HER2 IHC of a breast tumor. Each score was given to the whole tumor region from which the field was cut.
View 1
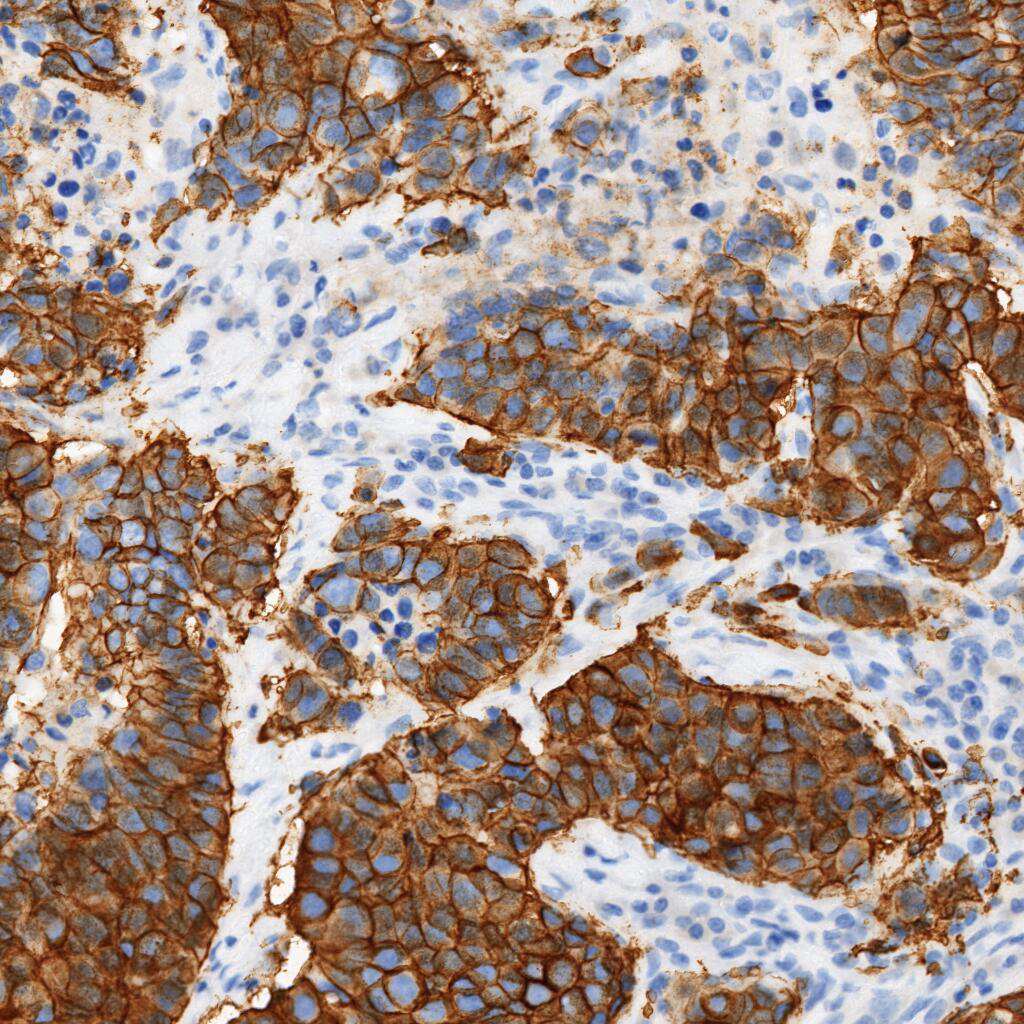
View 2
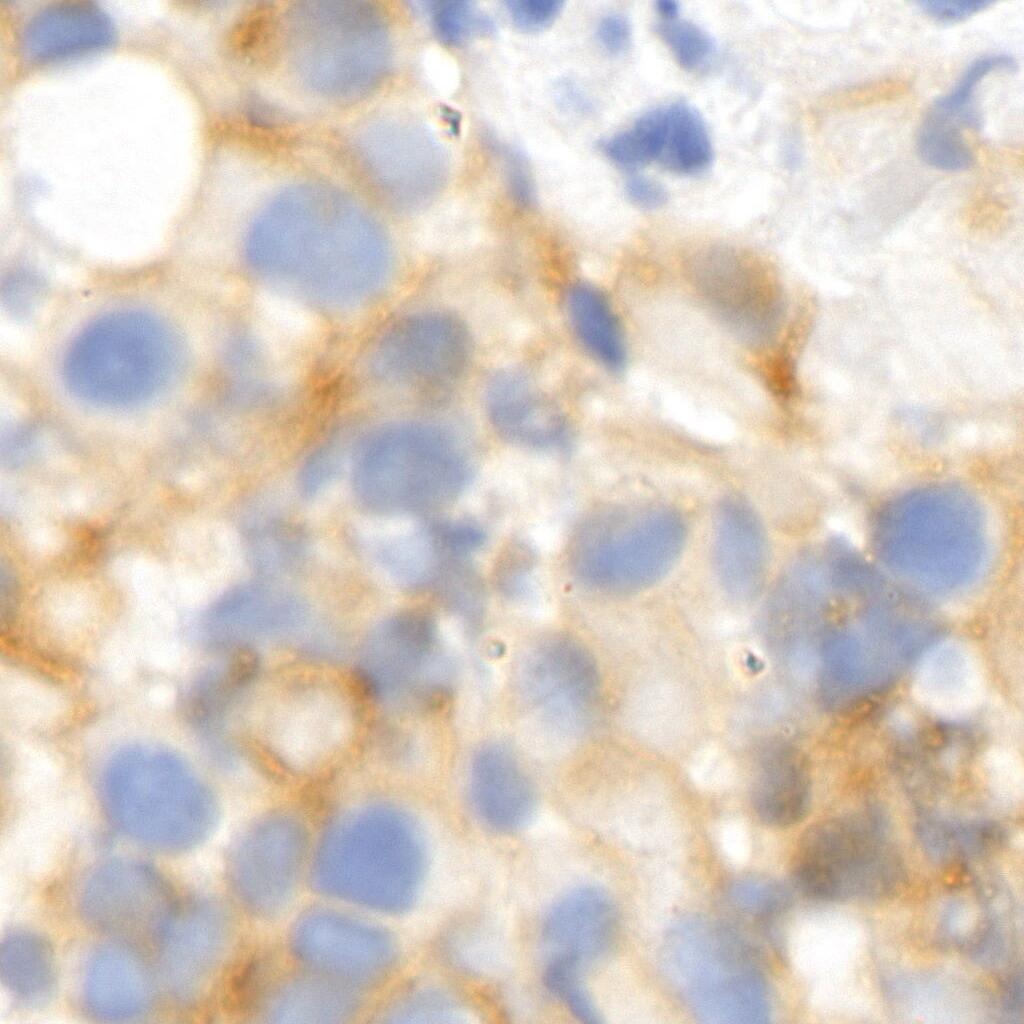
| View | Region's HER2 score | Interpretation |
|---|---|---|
| 1 | 3+ | positive |
| 2 | 2+ | equivocal |